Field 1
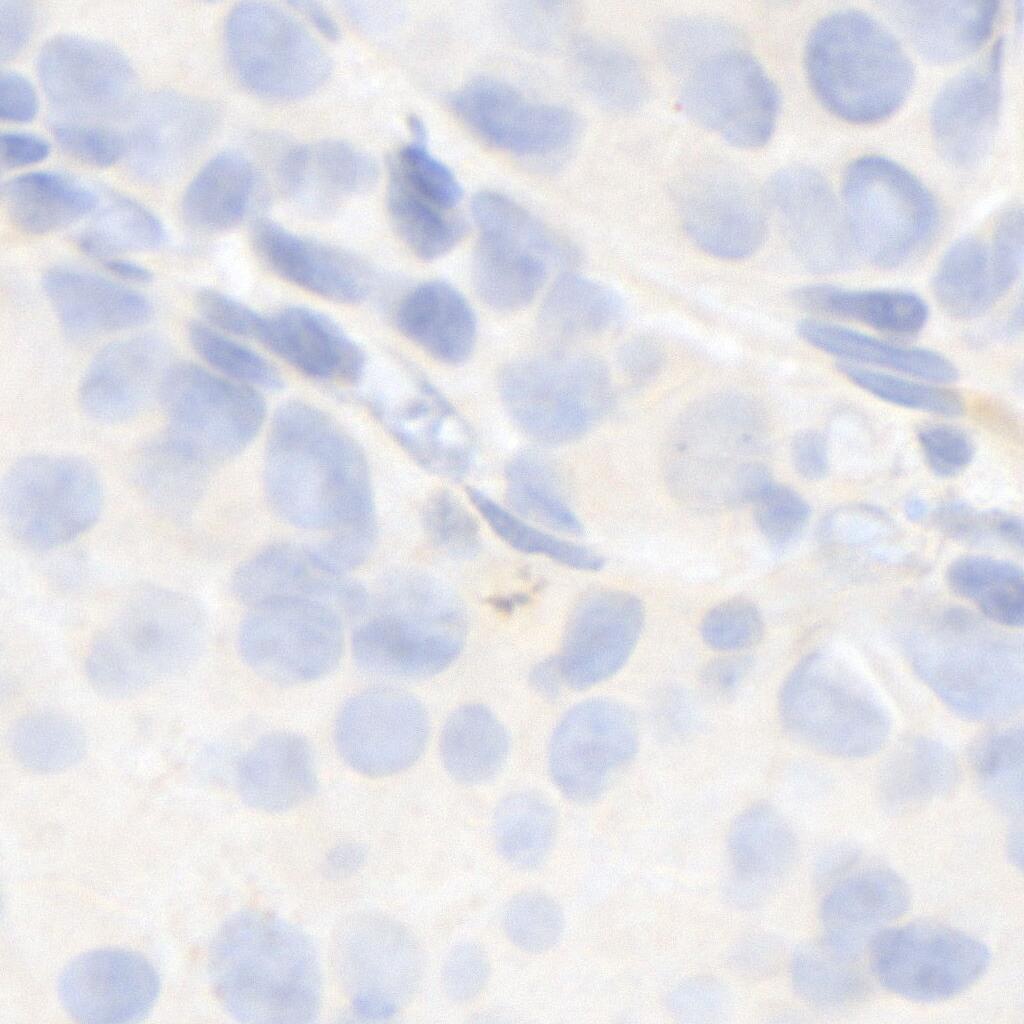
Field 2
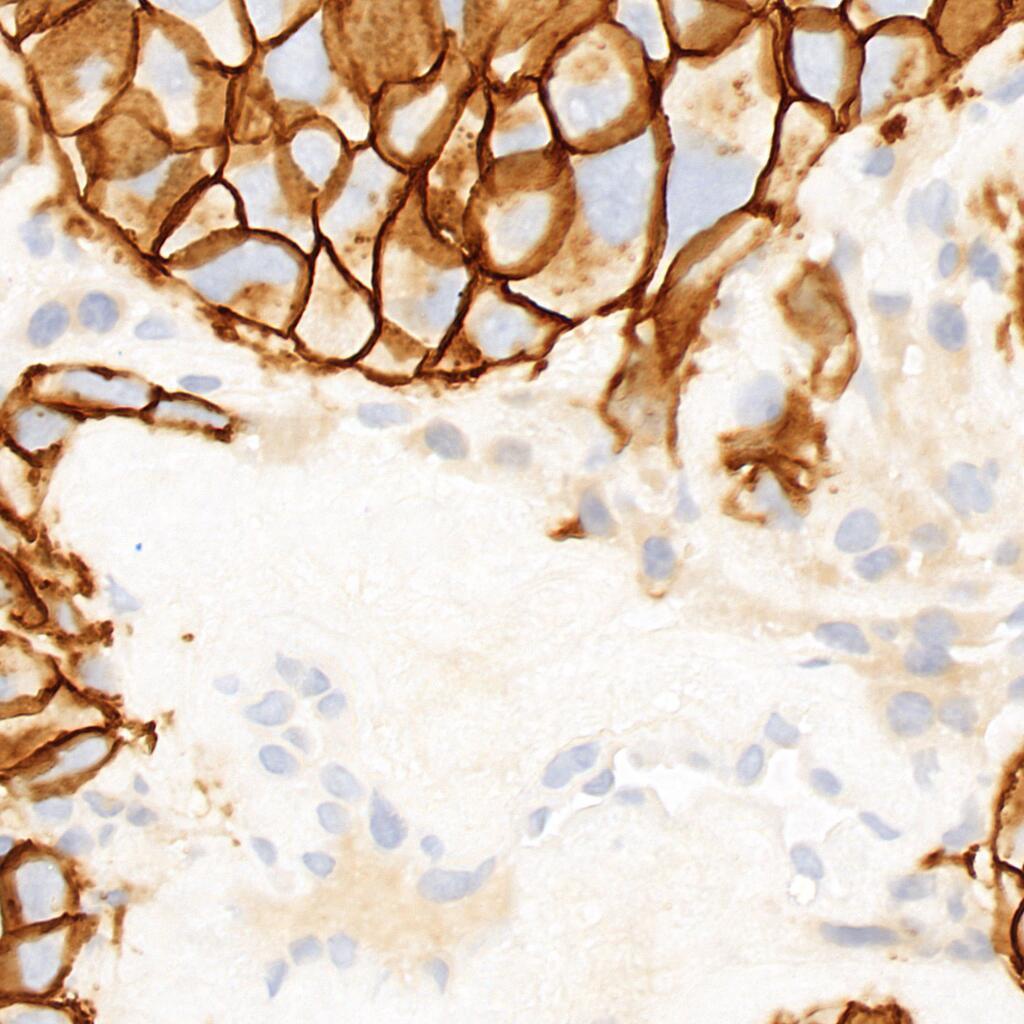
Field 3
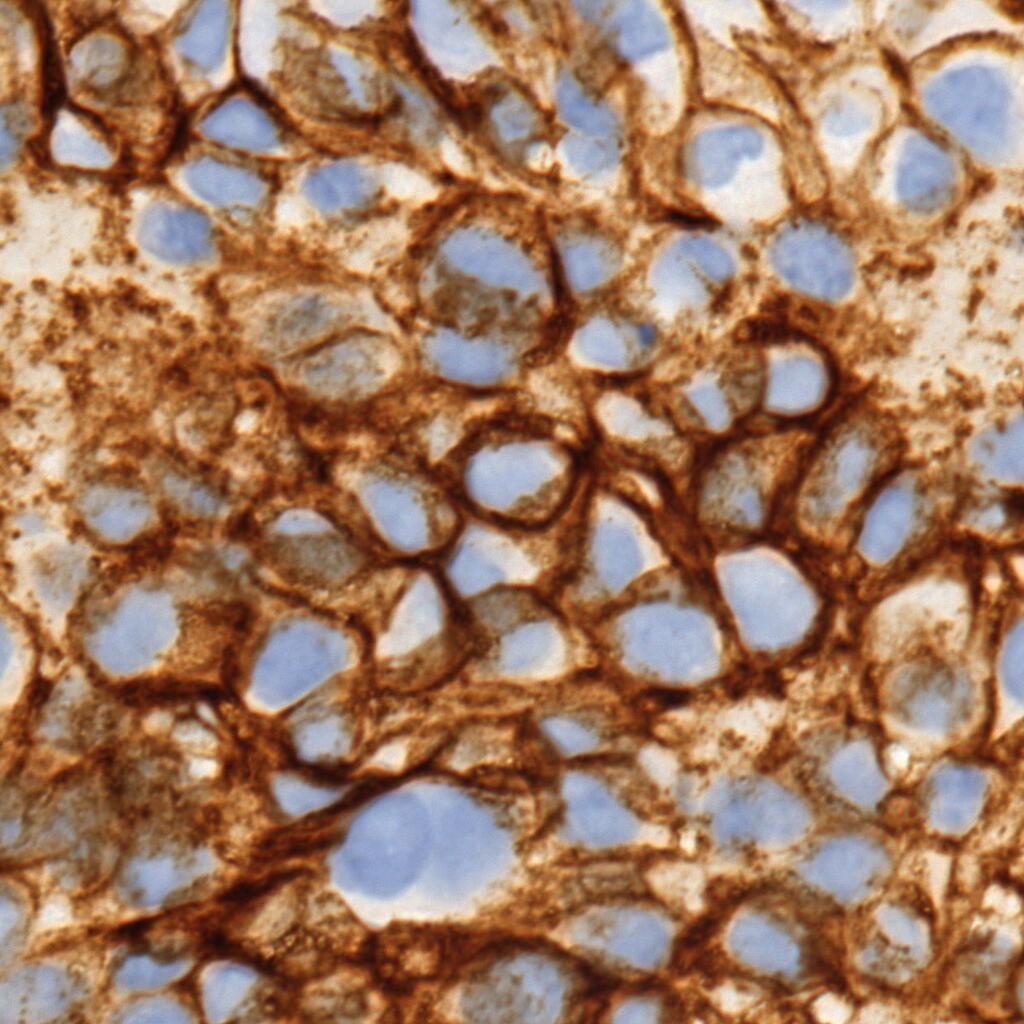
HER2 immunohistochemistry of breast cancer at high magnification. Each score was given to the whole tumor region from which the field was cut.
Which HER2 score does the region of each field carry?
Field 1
The region scores 0, which is negative.
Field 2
The region is positive for HER2 by immunohistochemistry (score 3+).
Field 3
HER2 score of the region: 3+, positive.